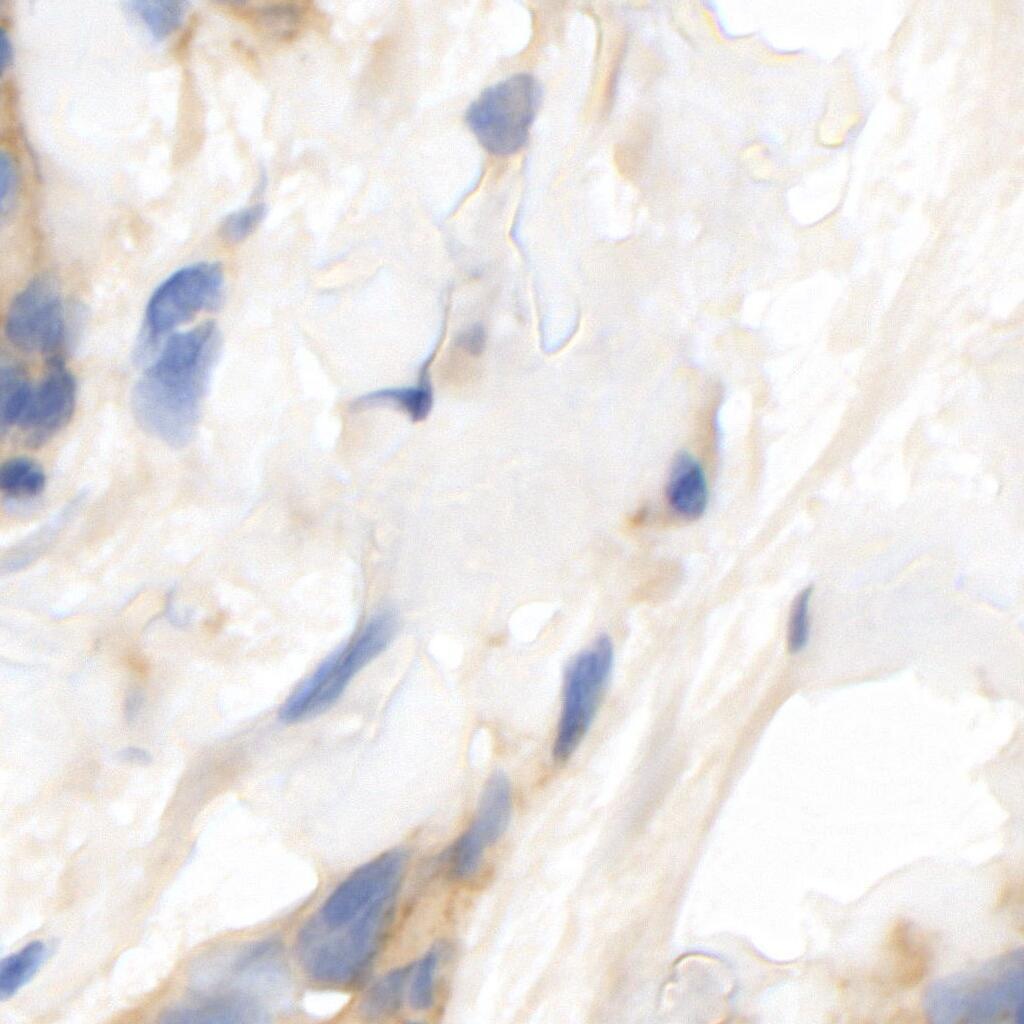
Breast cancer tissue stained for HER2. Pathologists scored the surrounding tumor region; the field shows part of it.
Region's HER2 IHC score: 1+
Interpretation: negative